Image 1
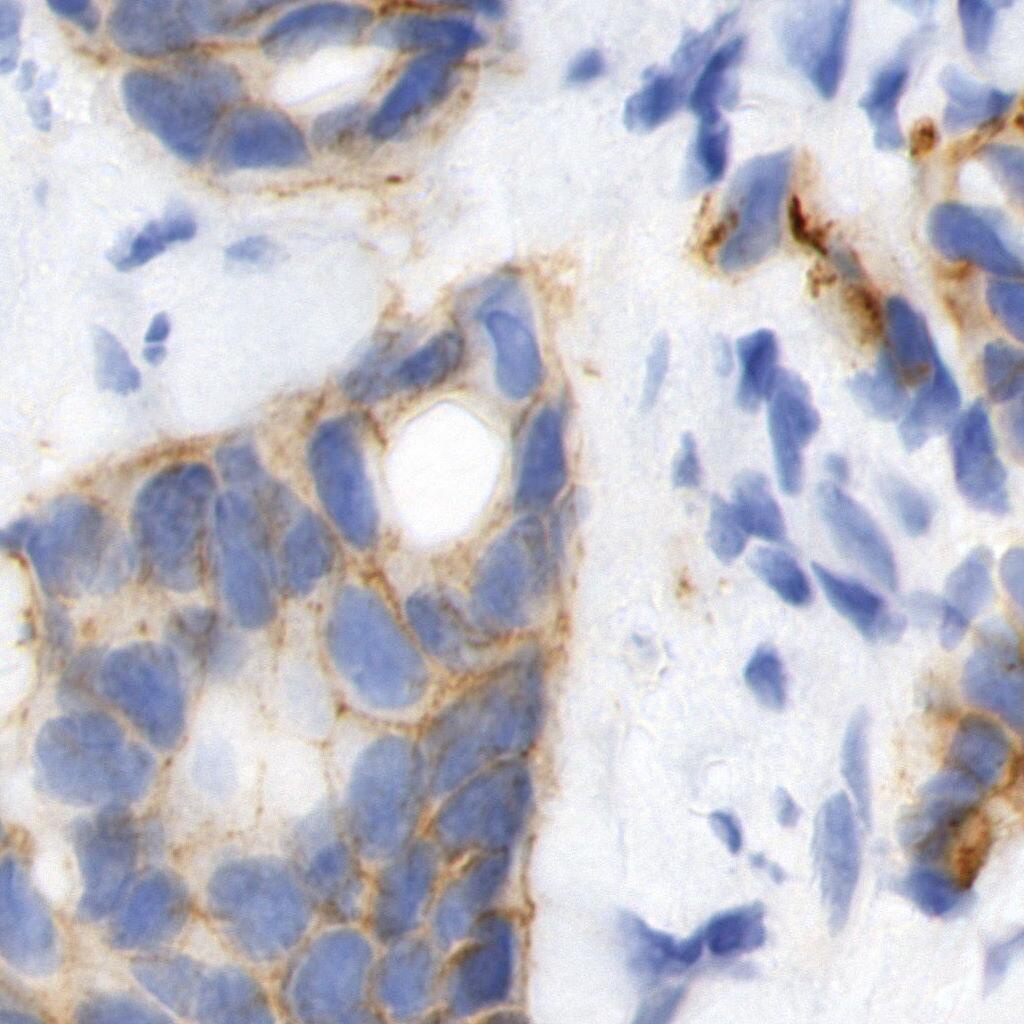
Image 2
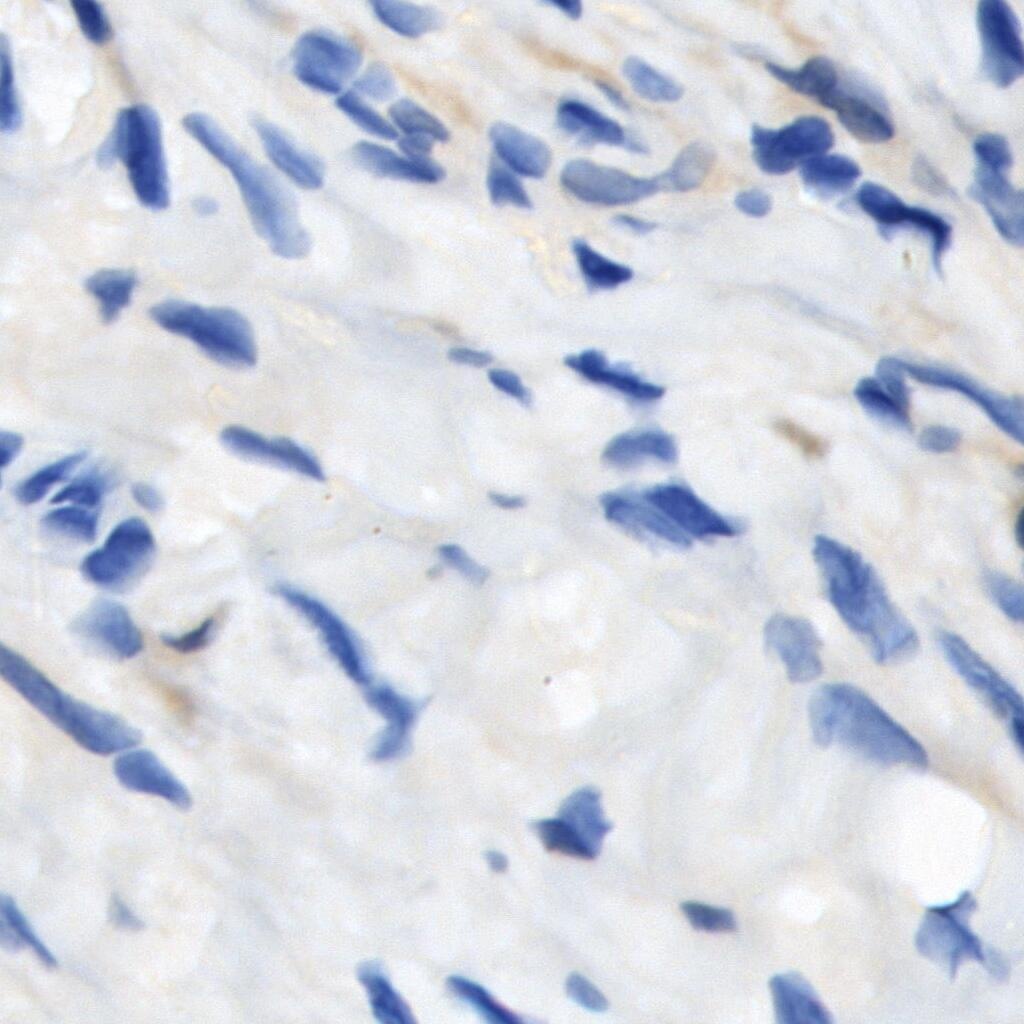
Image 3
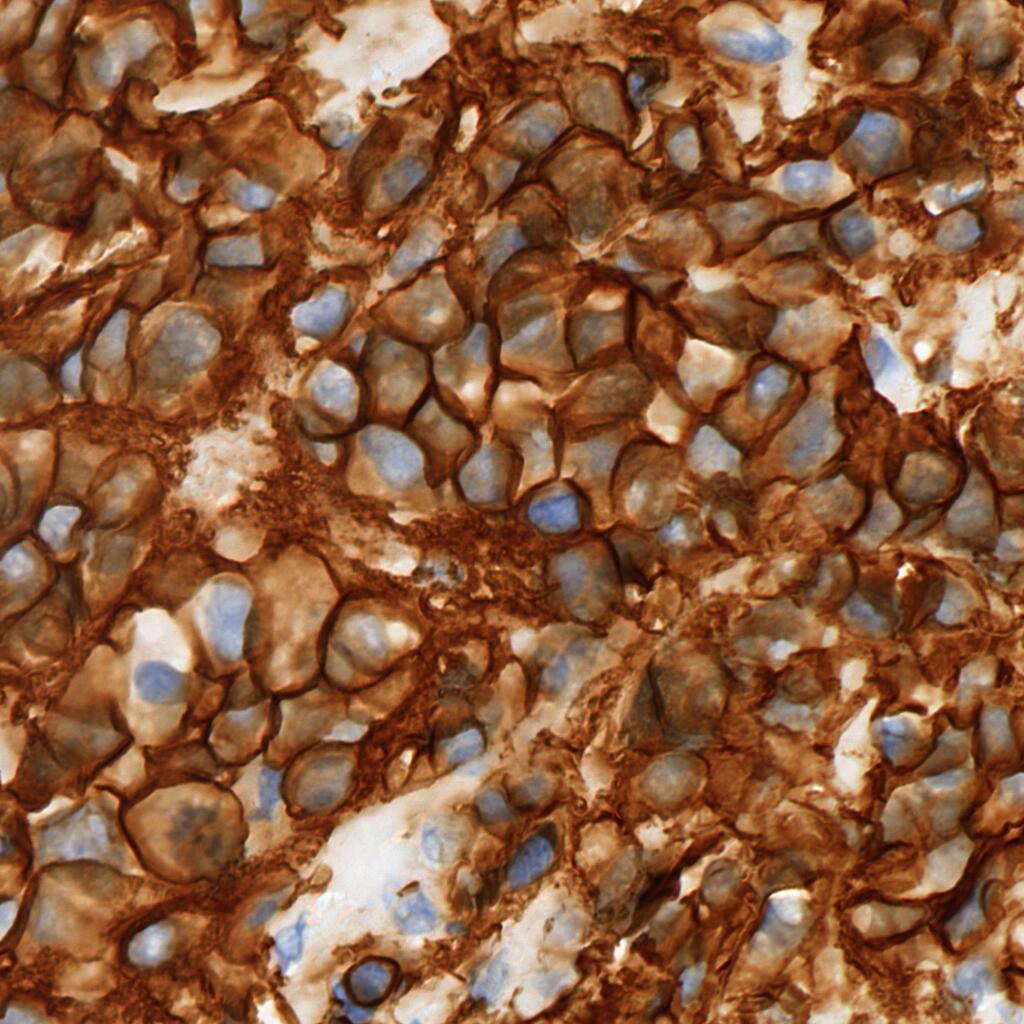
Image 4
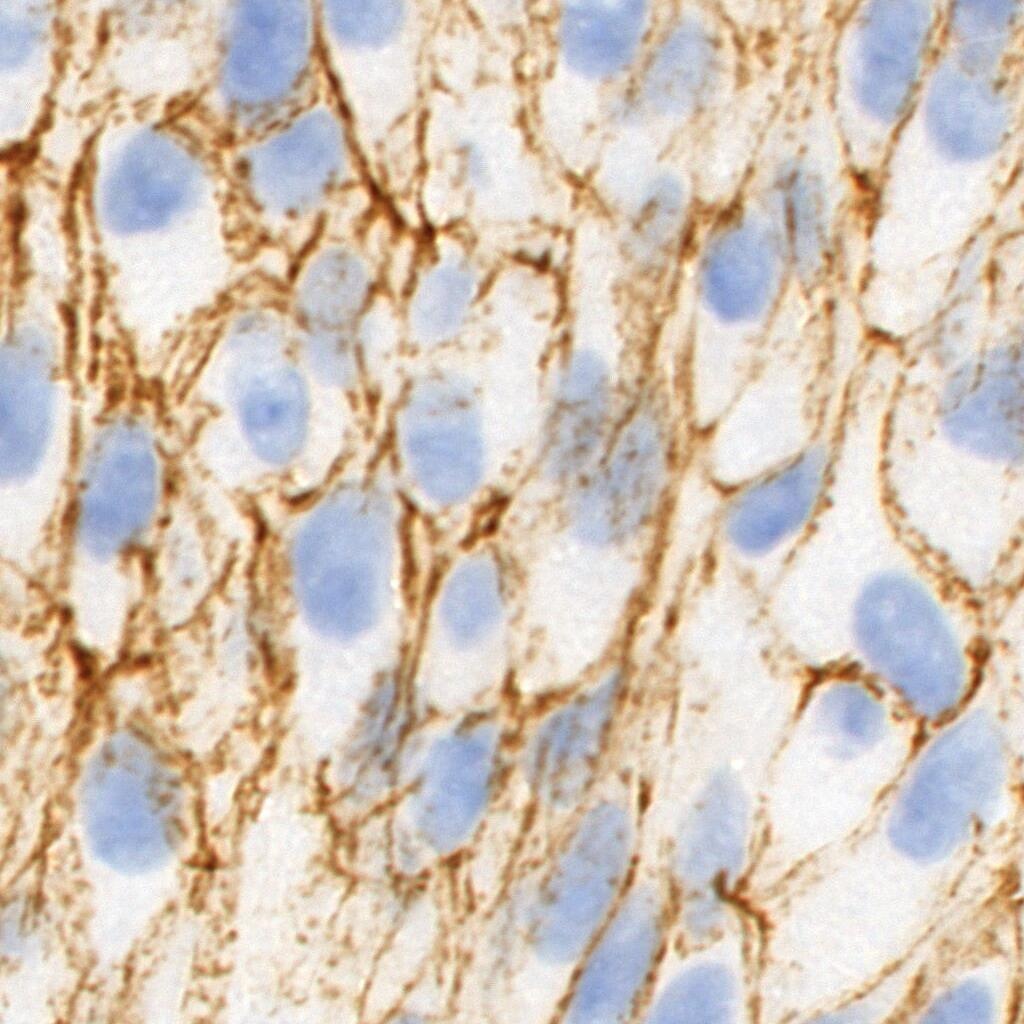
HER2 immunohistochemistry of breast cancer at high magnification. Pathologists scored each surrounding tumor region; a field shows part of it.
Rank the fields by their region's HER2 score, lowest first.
Image 2 (0), Image 1 (1+), Image 4 (2+), Image 3 (3+).
Image 1: negative.
Image 2: negative.
Image 3: positive.
Image 4: equivocal.